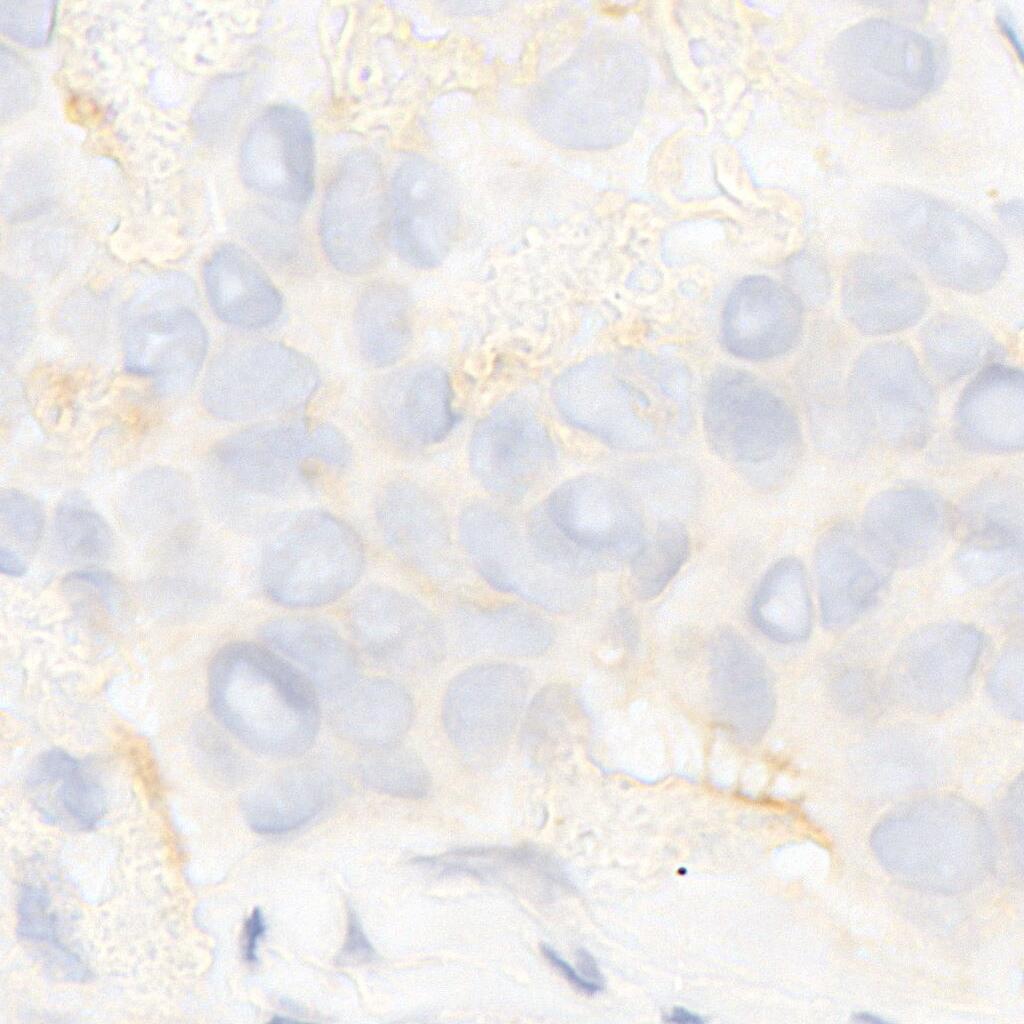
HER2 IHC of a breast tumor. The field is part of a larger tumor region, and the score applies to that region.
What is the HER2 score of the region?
The region scores 0, which is negative.